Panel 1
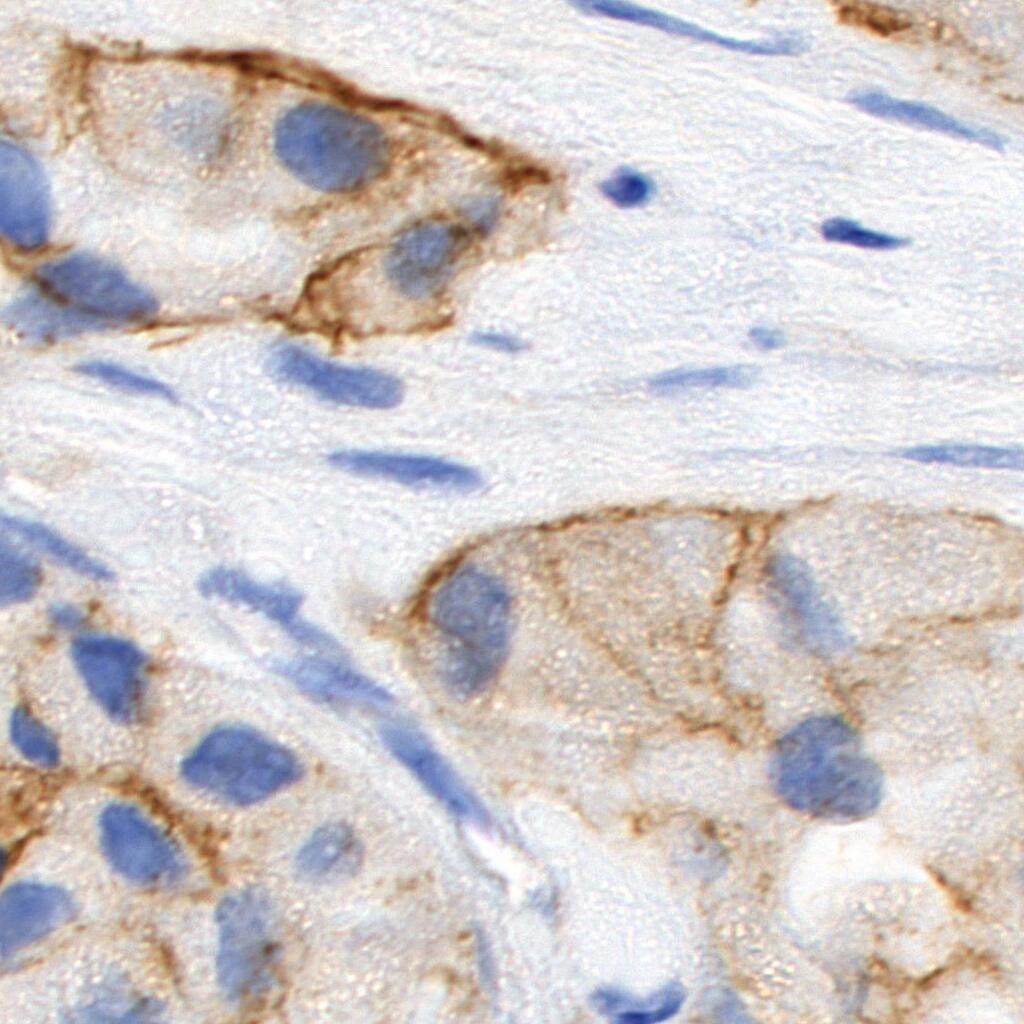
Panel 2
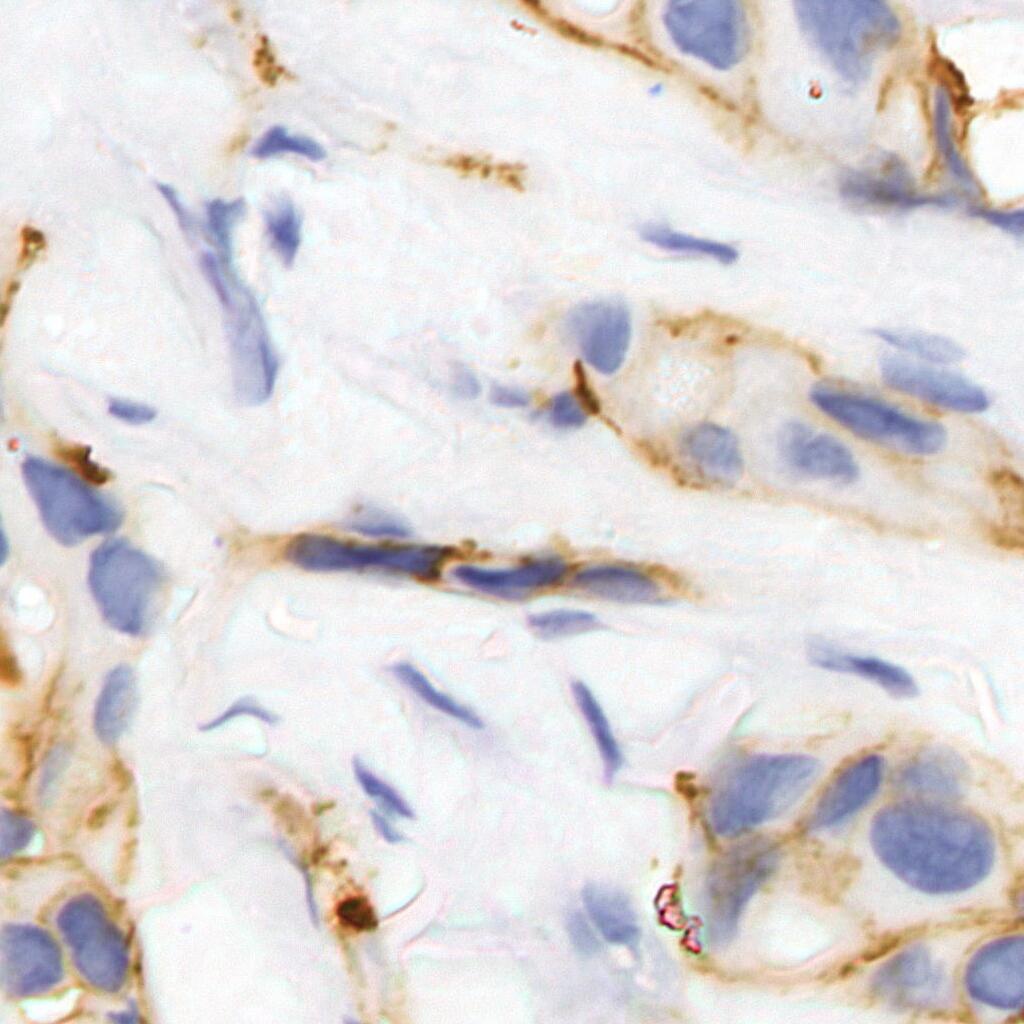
HER2 IHC of a breast tumor.
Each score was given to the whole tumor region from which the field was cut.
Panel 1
IHC score of the tumor region: 2+, equivocal. This score means weak to moderate circumferential membrane staining in over 10% of tumor cells.
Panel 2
Region's HER2 IHC score: 1+, negative. This score means faint or weak, incomplete membrane staining.